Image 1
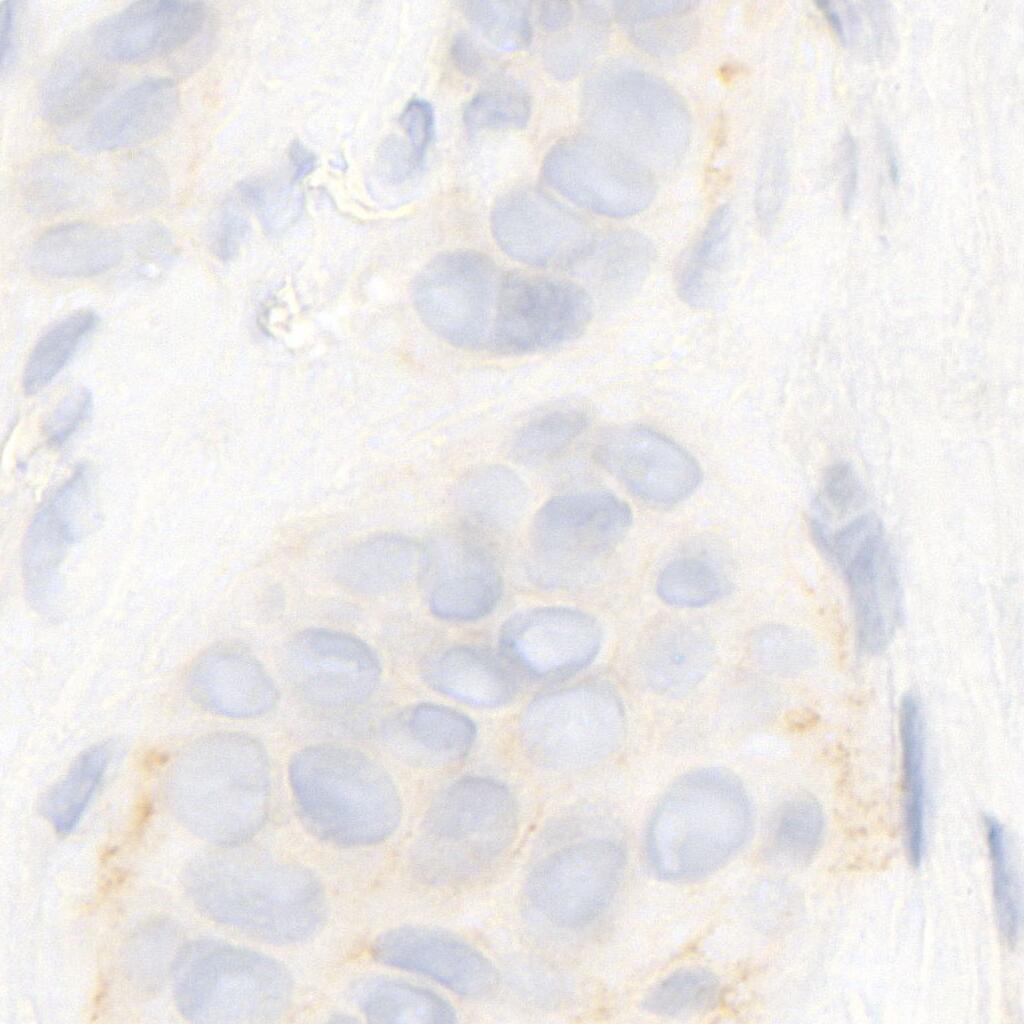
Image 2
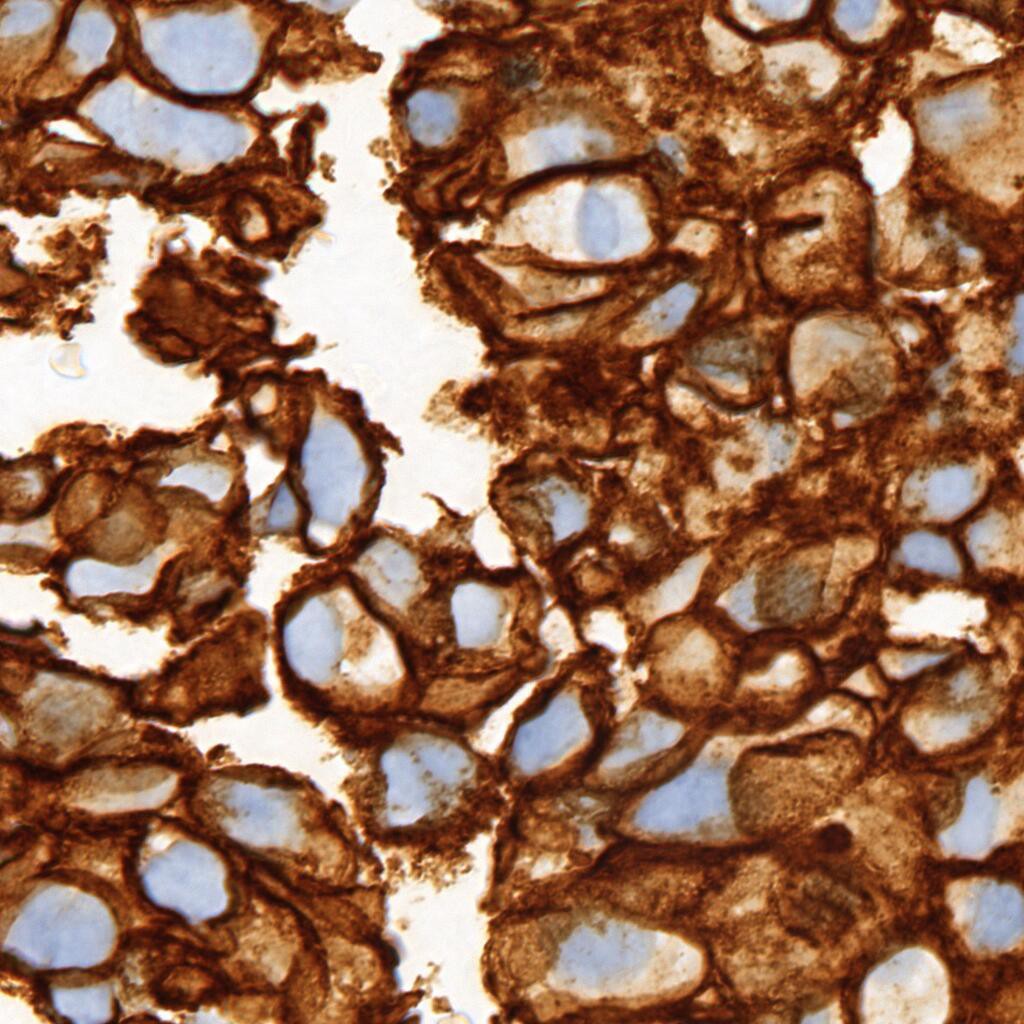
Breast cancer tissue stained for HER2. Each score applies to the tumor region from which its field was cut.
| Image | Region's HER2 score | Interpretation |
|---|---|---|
| 1 | 0 | negative |
| 2 | 3+ | positive |